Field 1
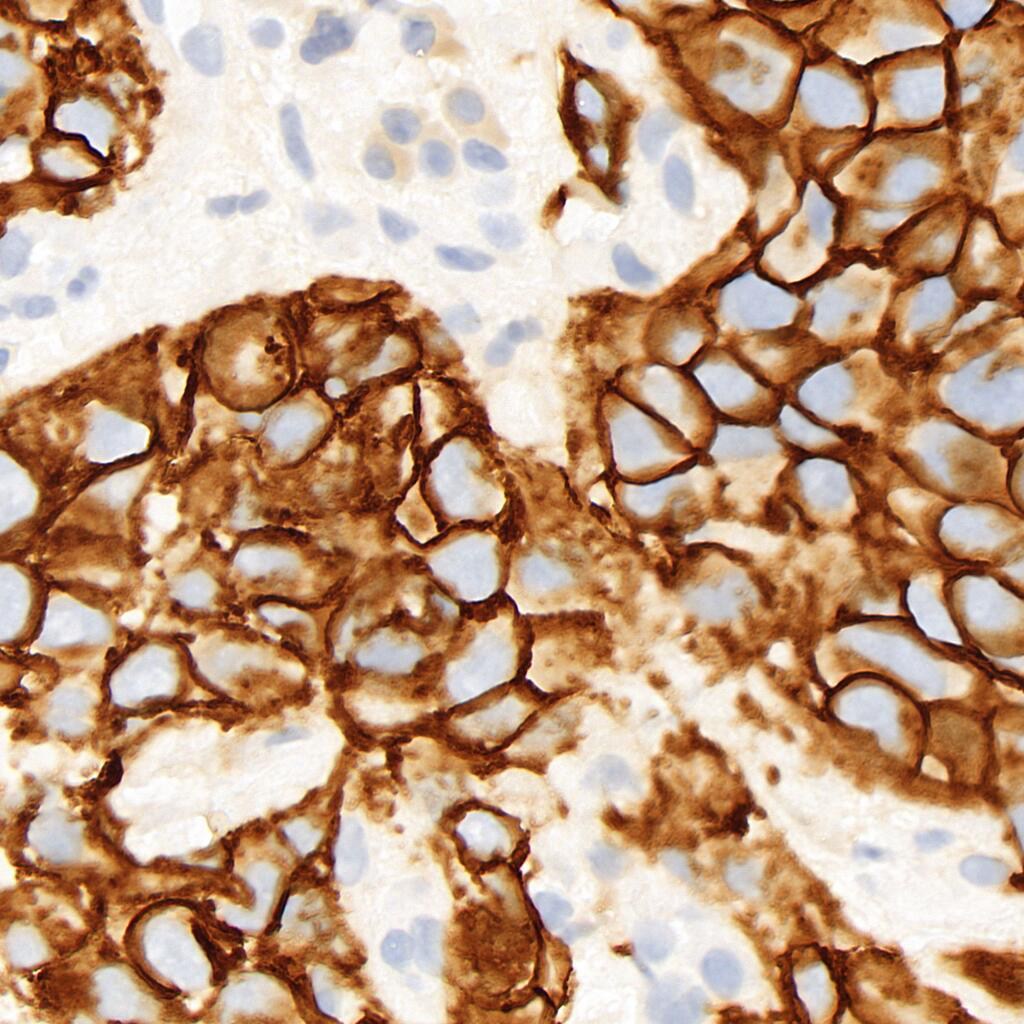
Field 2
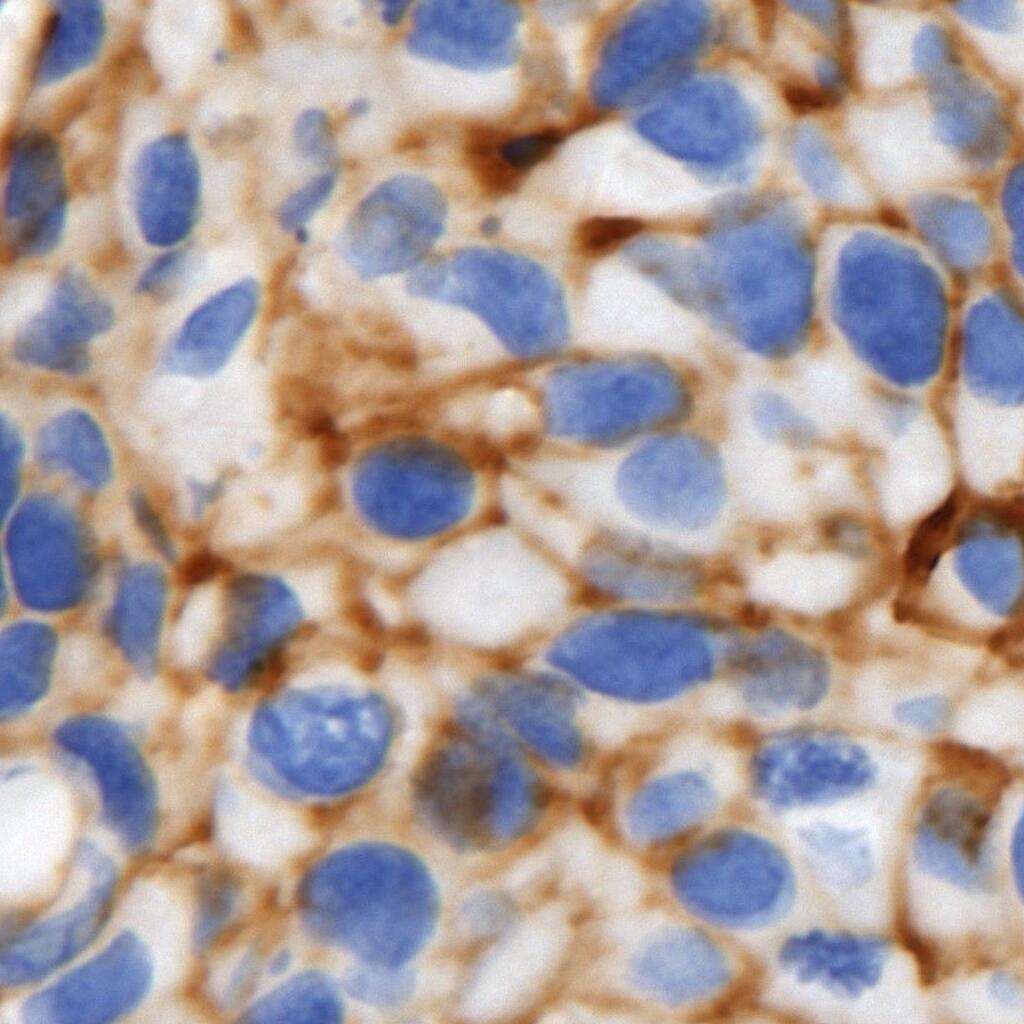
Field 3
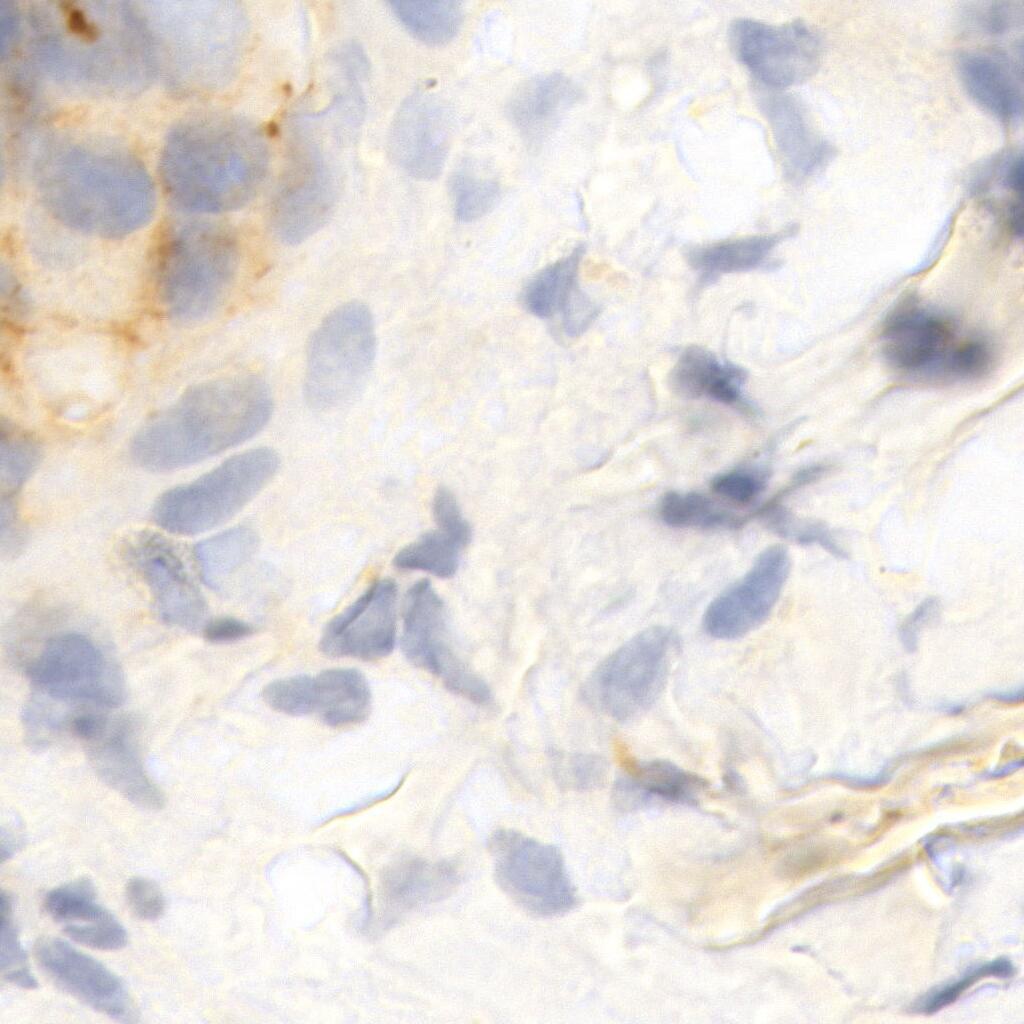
Breast carcinoma, HER2 immunostain.
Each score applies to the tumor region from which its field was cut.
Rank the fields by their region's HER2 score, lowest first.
Field 3 (1+), Field 2 (2+), Field 1 (3+).
Field 1: positive.
Field 2: equivocal.
Field 3: negative.